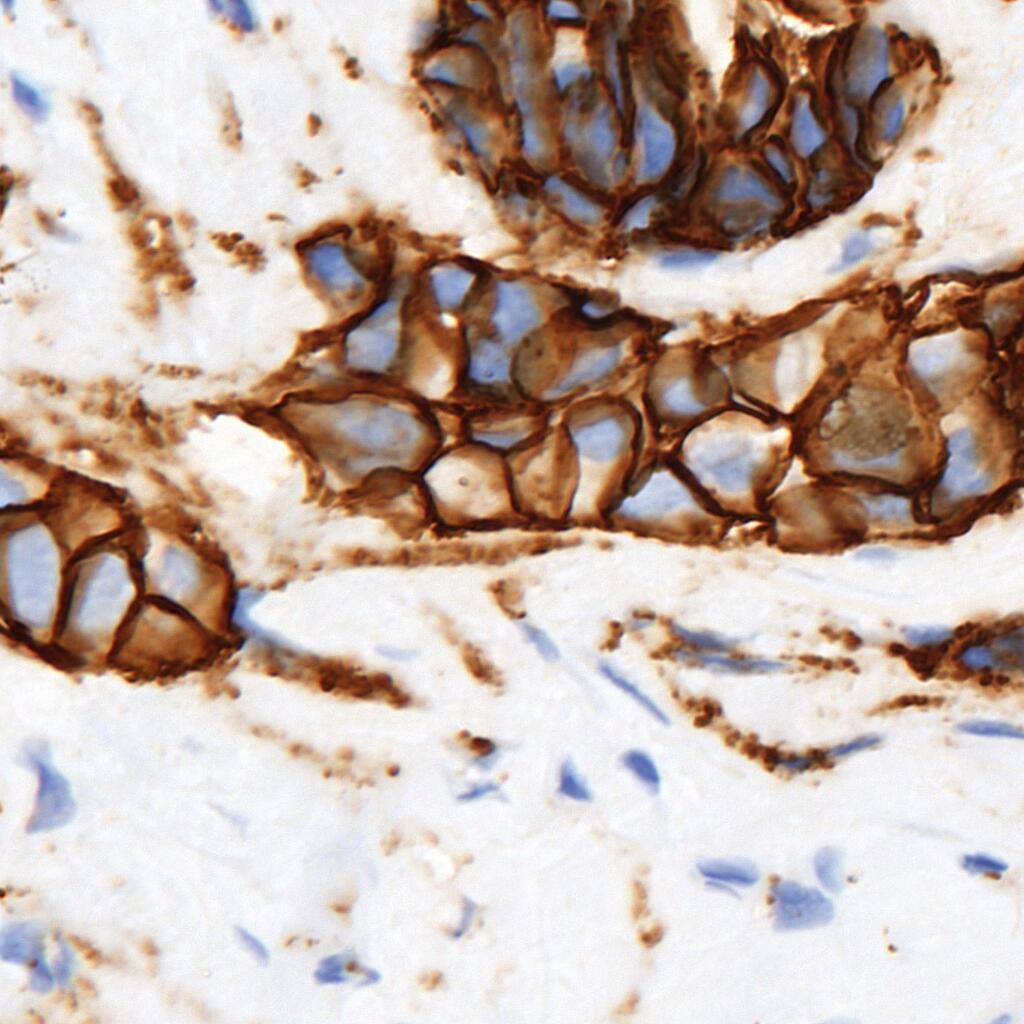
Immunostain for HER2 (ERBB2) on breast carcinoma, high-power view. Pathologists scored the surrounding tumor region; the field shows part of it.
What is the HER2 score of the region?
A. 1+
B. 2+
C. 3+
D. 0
C. 3+